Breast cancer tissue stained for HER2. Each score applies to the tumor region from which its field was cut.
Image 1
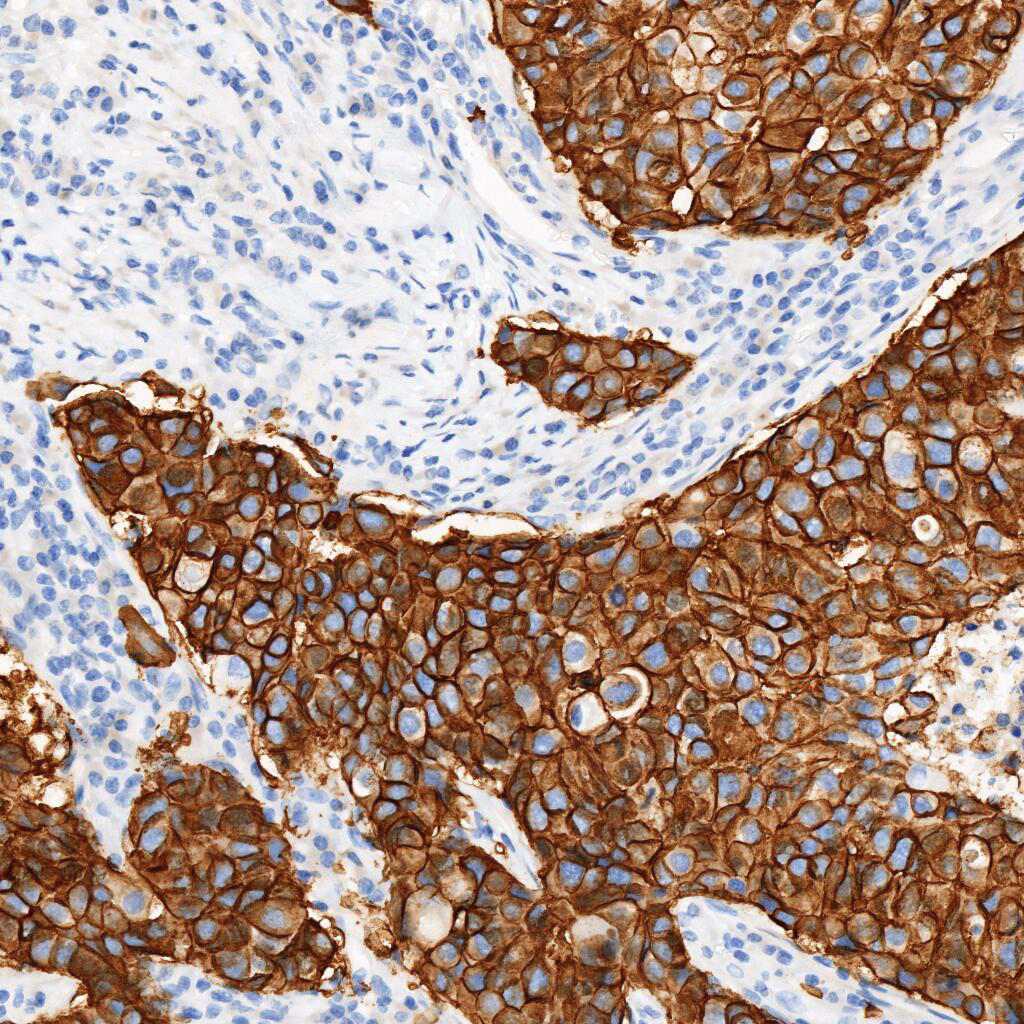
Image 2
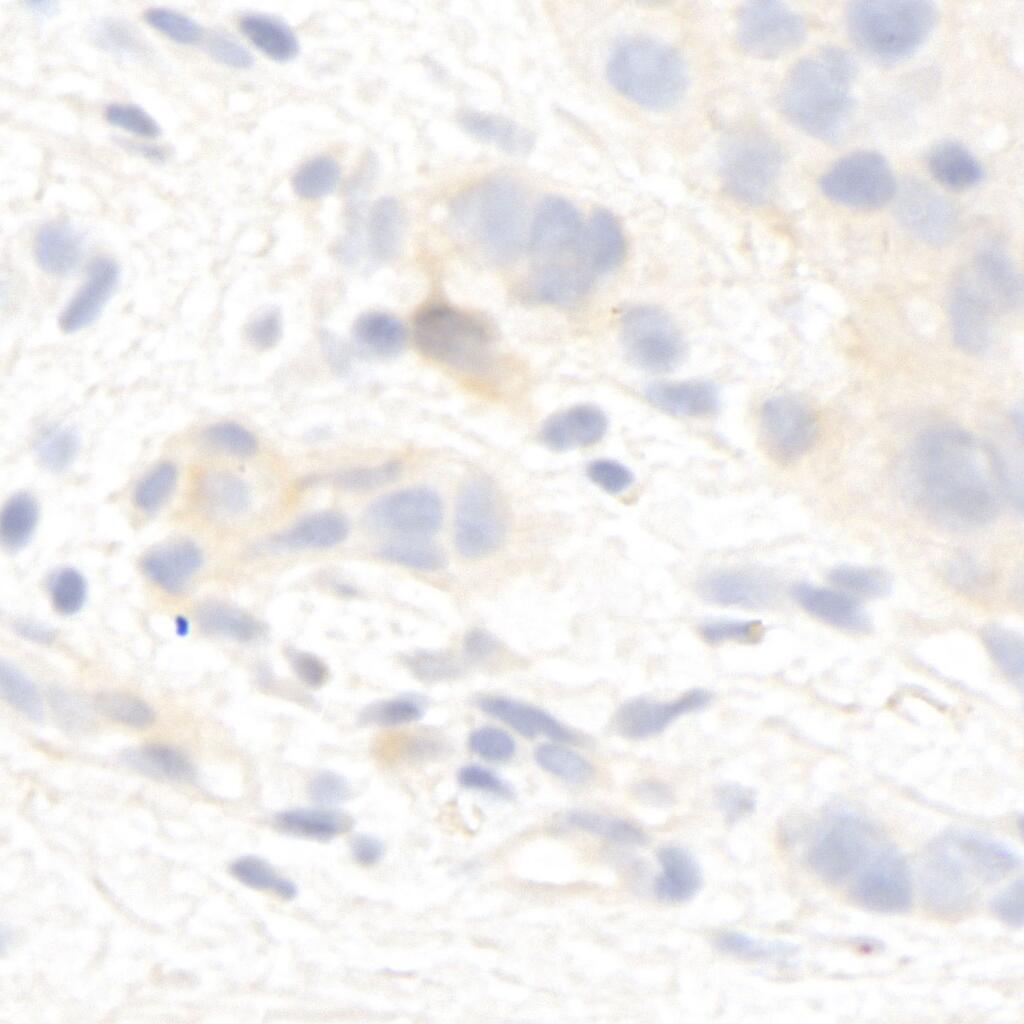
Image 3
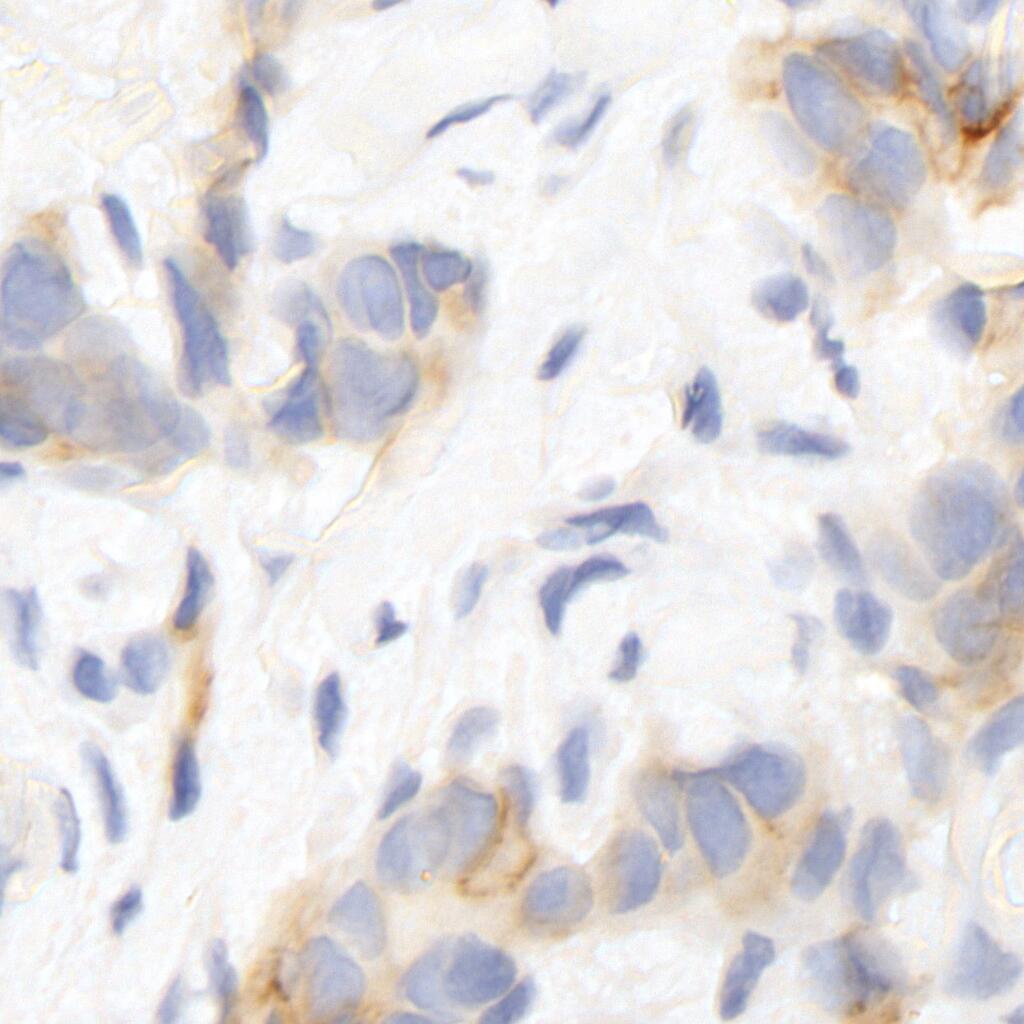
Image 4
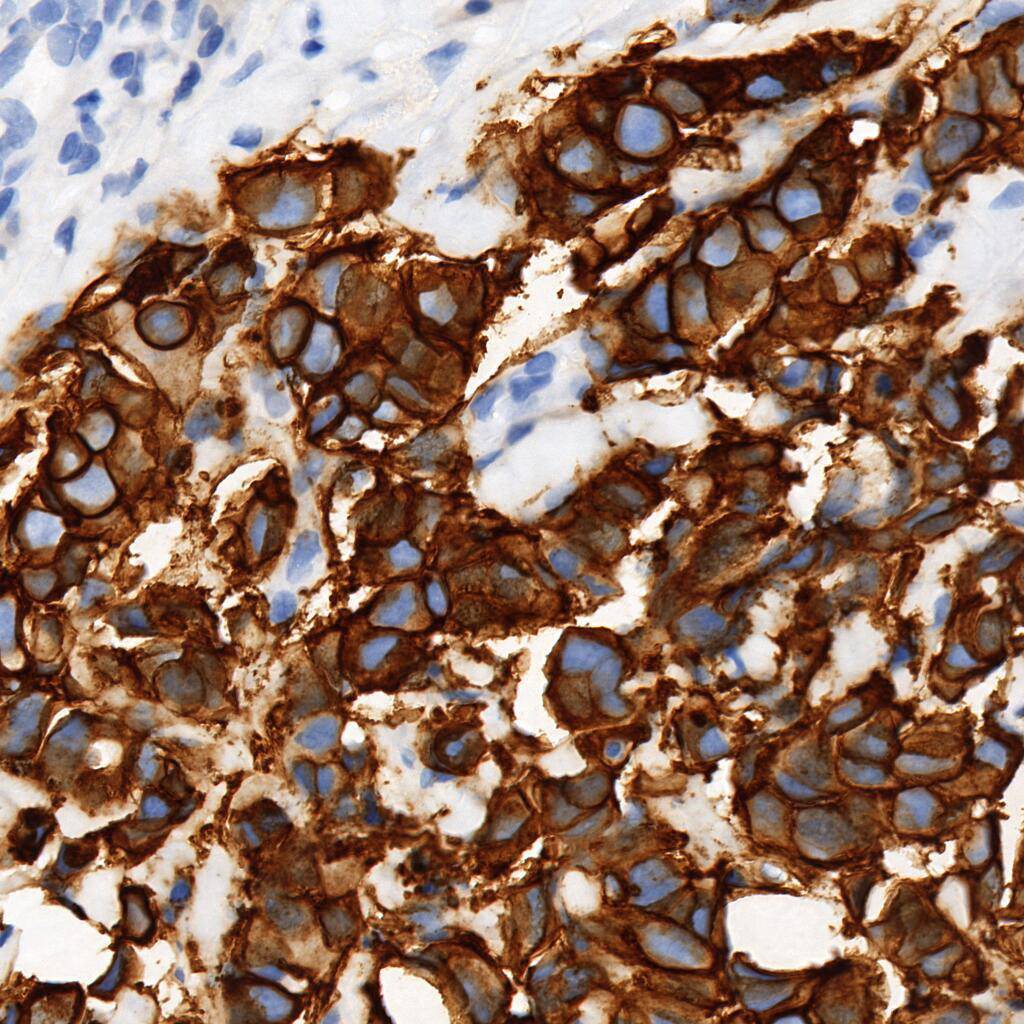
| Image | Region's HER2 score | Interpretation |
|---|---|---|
| 1 | 3+ | positive |
| 2 | 0 | negative |
| 3 | 1+ | negative |
| 4 | 3+ | positive |